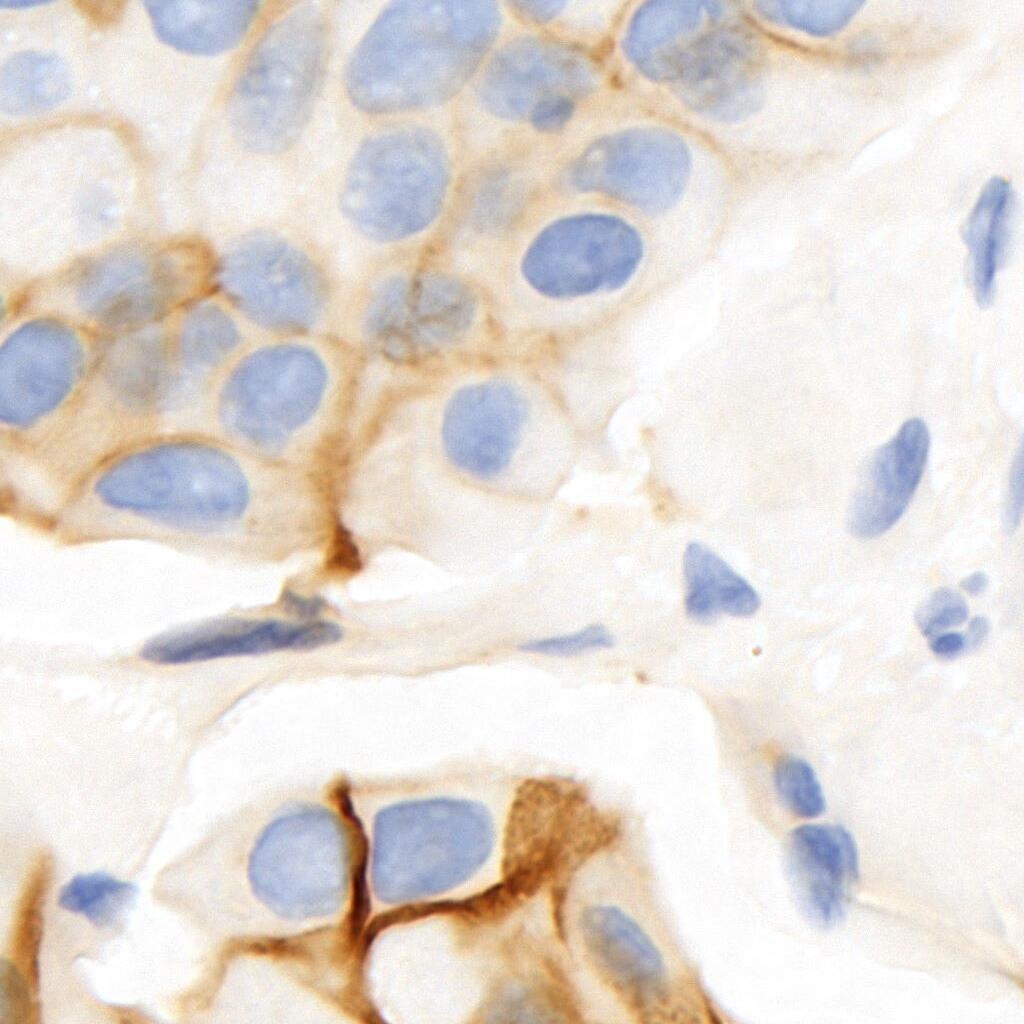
Breast cancer tissue stained for HER2.
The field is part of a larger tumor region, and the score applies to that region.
The region scores 2+, a score defined as weak to moderate circumferential membrane staining in over 10% of tumor cells. The result is equivocal.